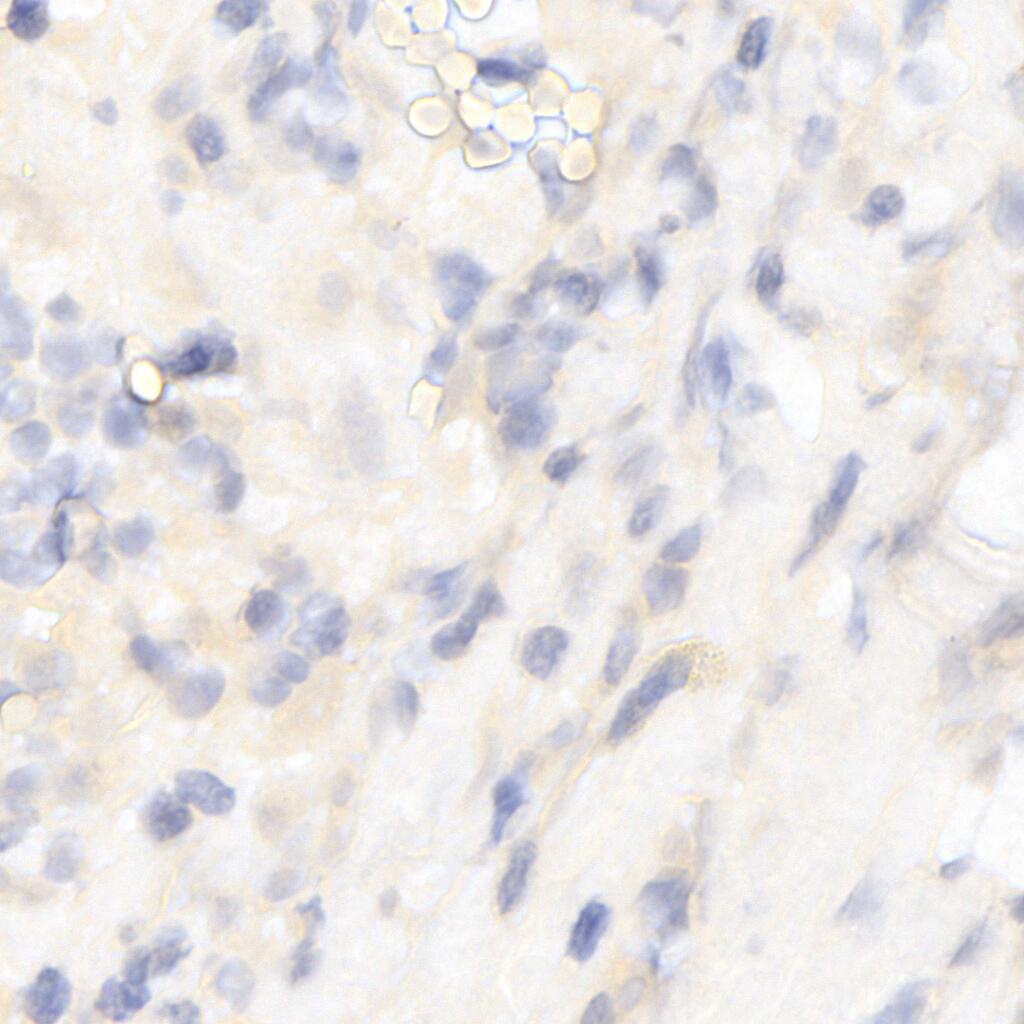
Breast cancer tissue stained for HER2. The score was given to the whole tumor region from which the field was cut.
IHC score of the tumor region: 0
Interpretation: negative